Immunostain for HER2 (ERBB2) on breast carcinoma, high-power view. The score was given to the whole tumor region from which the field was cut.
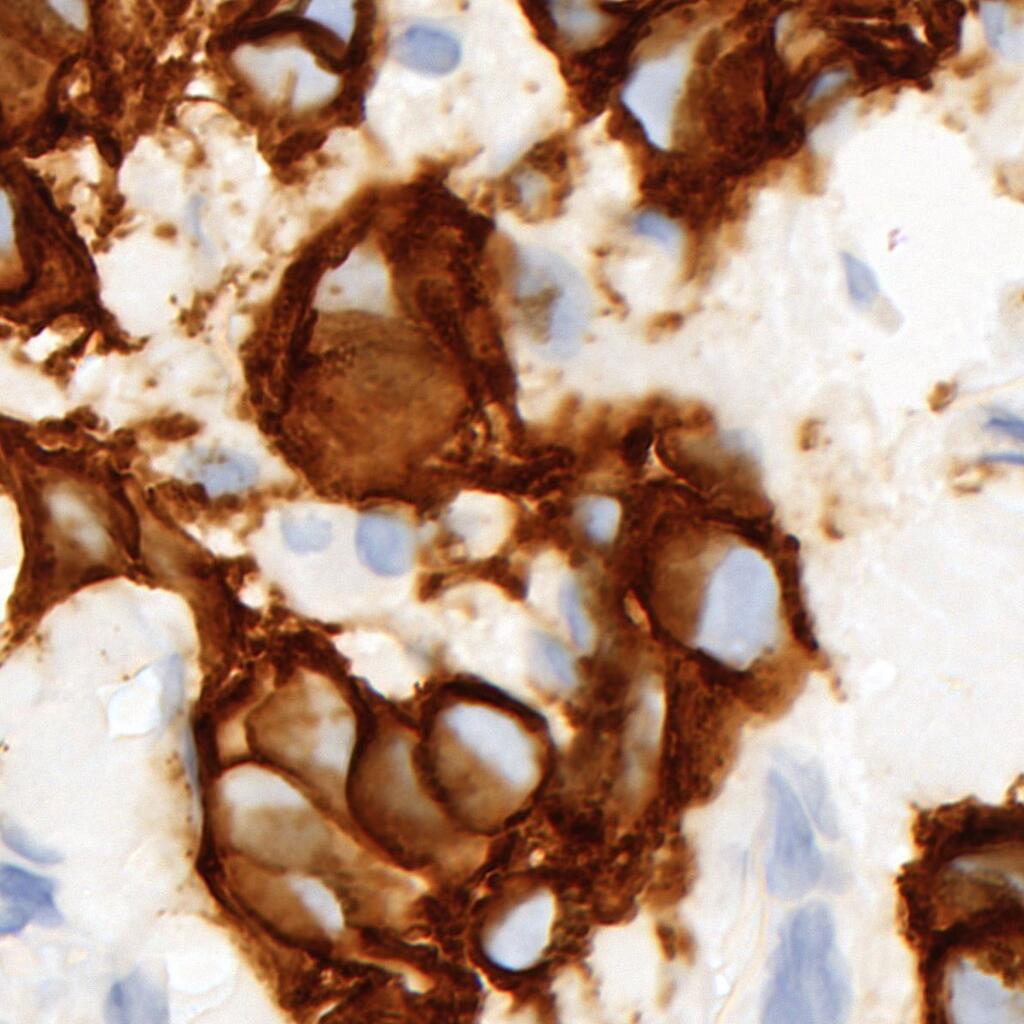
Region's HER2 IHC score: 3+, positive. This score means intense, complete circumferential membrane staining in over 10% of tumor cells.